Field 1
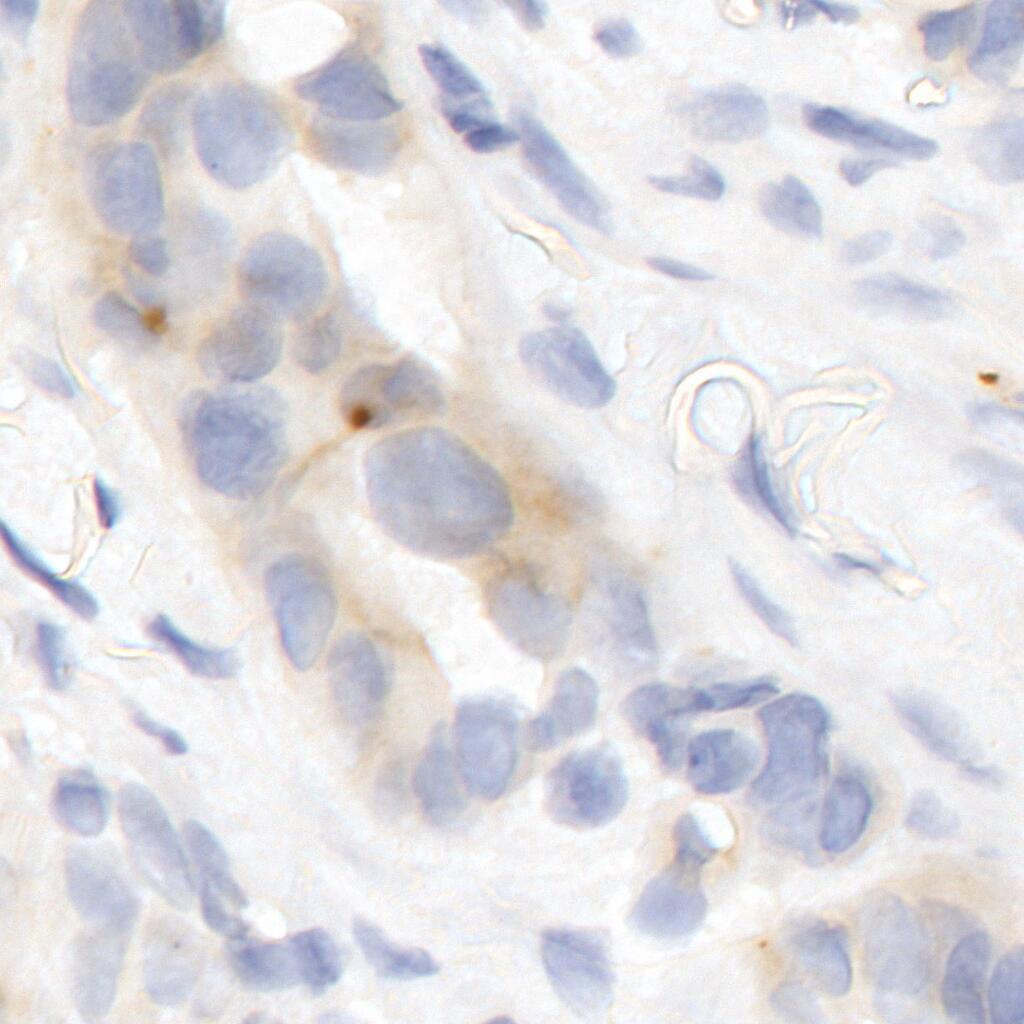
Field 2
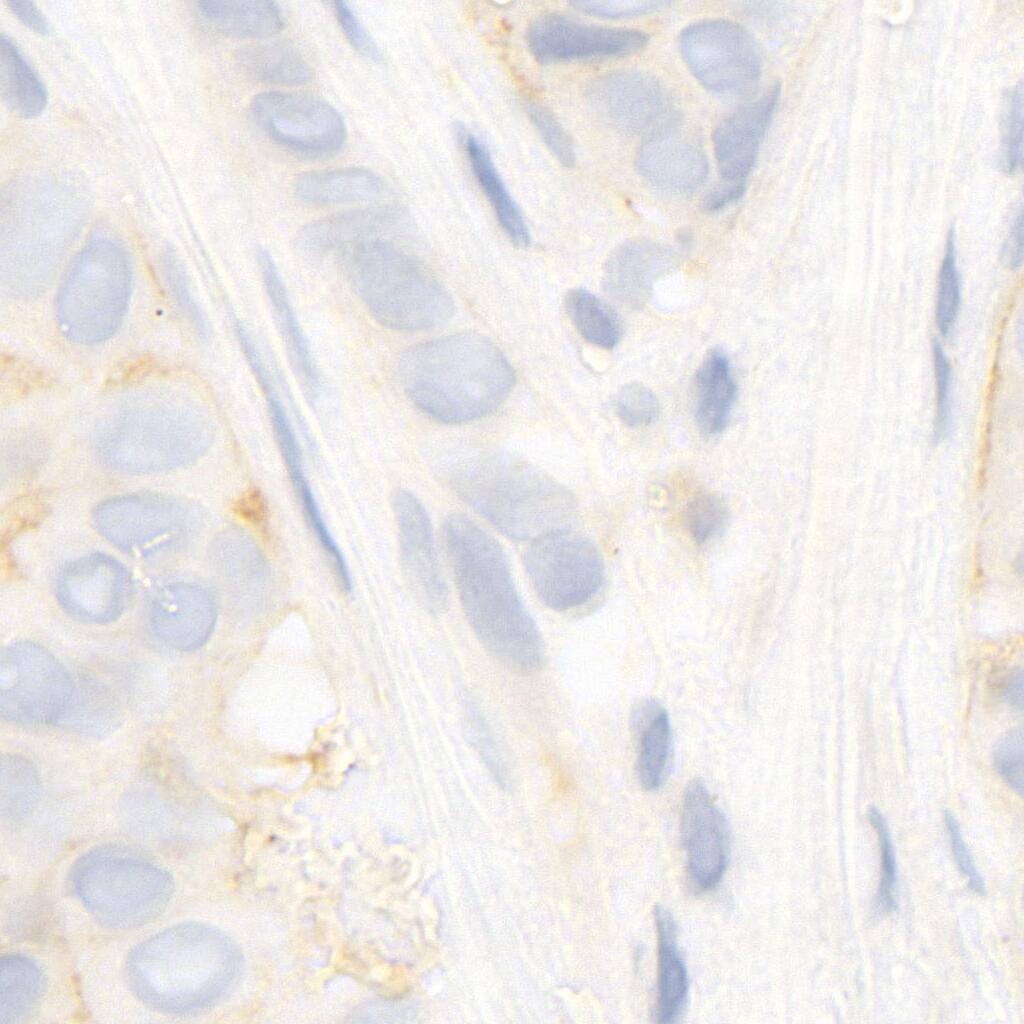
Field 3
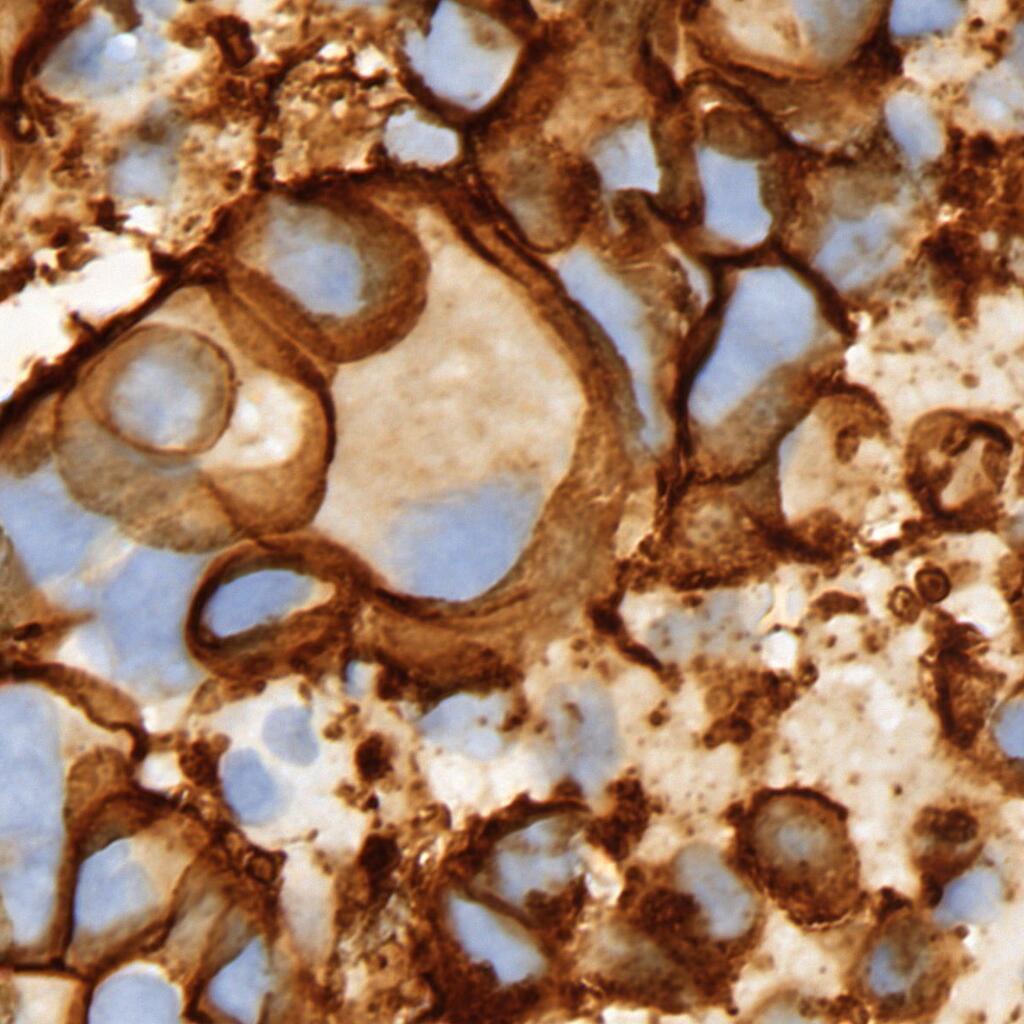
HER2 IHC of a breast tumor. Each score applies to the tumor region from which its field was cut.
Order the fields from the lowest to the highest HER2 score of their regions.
Field 2 (0), Field 1 (1+), Field 3 (3+).
Field 1: negative.
Field 2: negative.
Field 3: positive.